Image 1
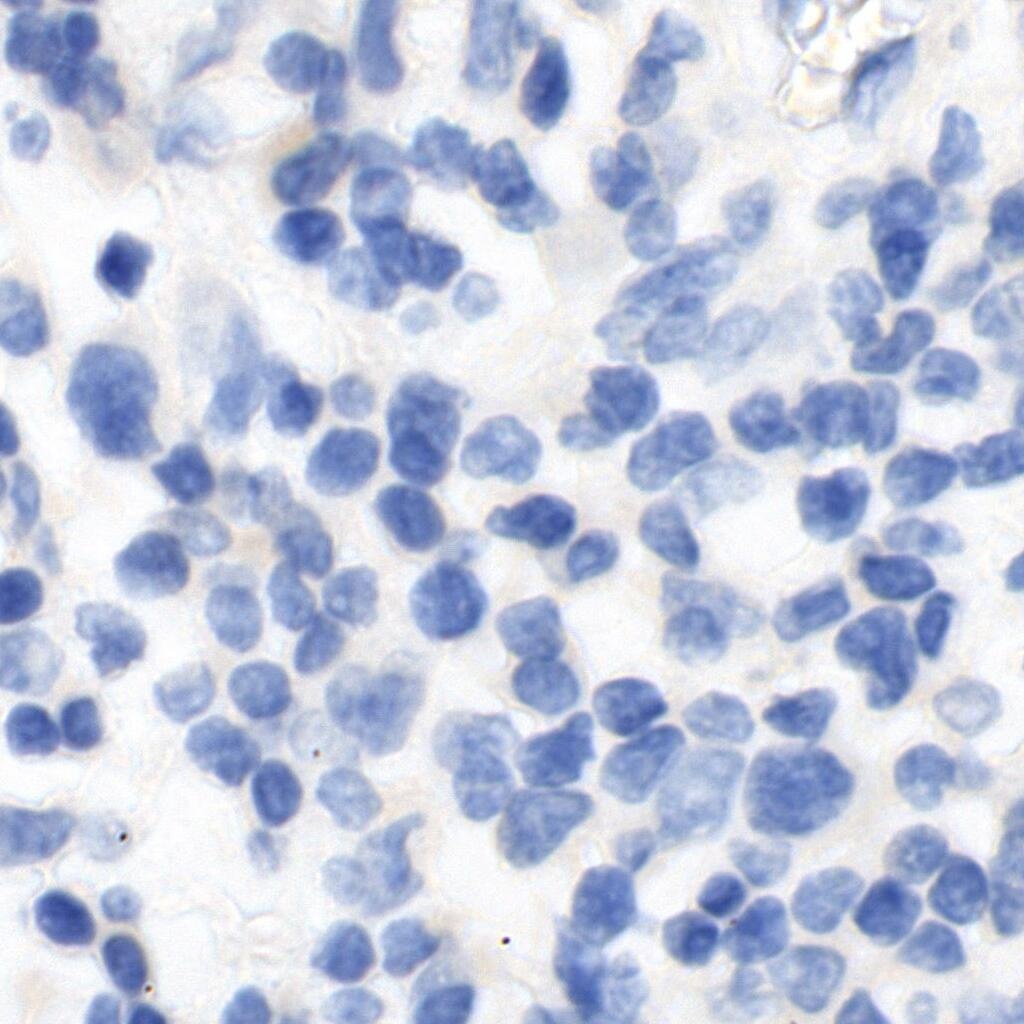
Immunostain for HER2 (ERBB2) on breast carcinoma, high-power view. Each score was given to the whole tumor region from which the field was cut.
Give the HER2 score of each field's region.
HER2 score of the region: 0 (negative).
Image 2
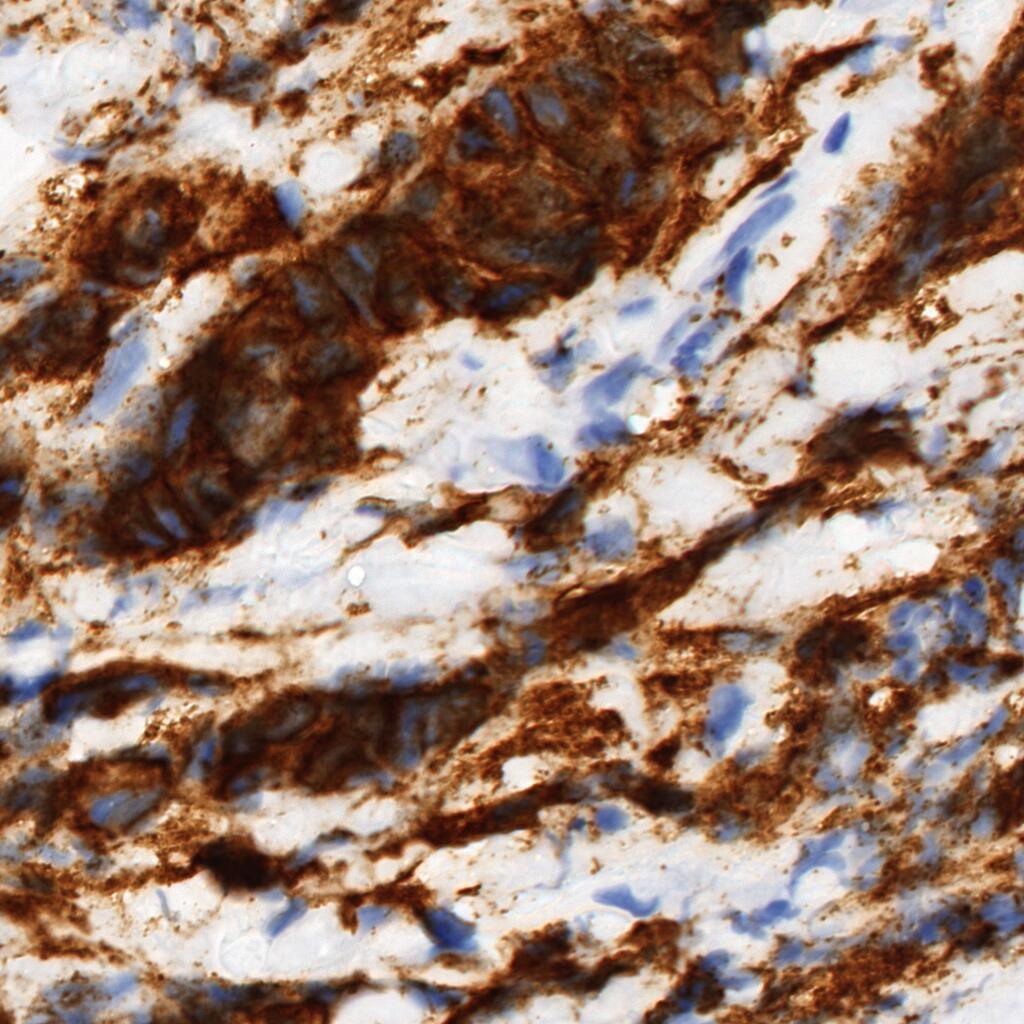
Region's HER2 IHC score: 3+ (positive).
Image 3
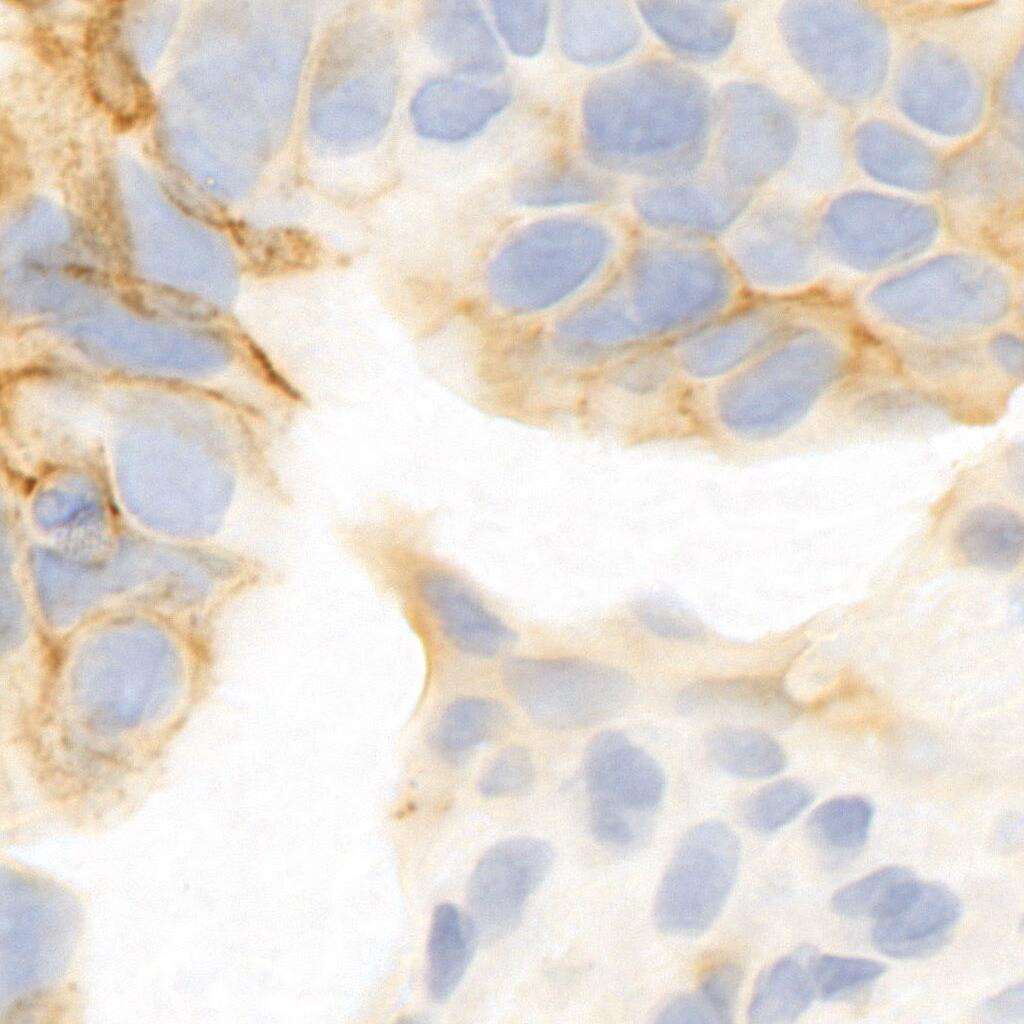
Region's HER2 IHC score: 1+, negative.